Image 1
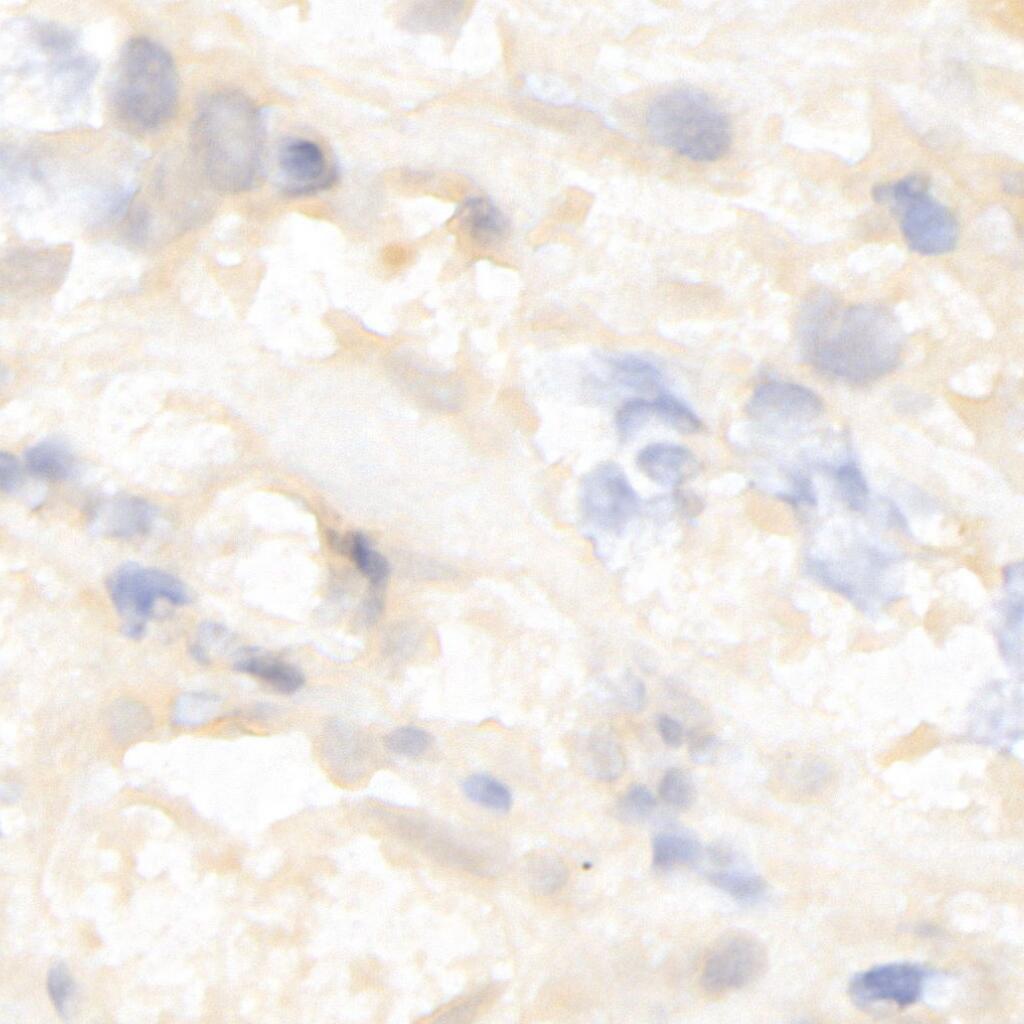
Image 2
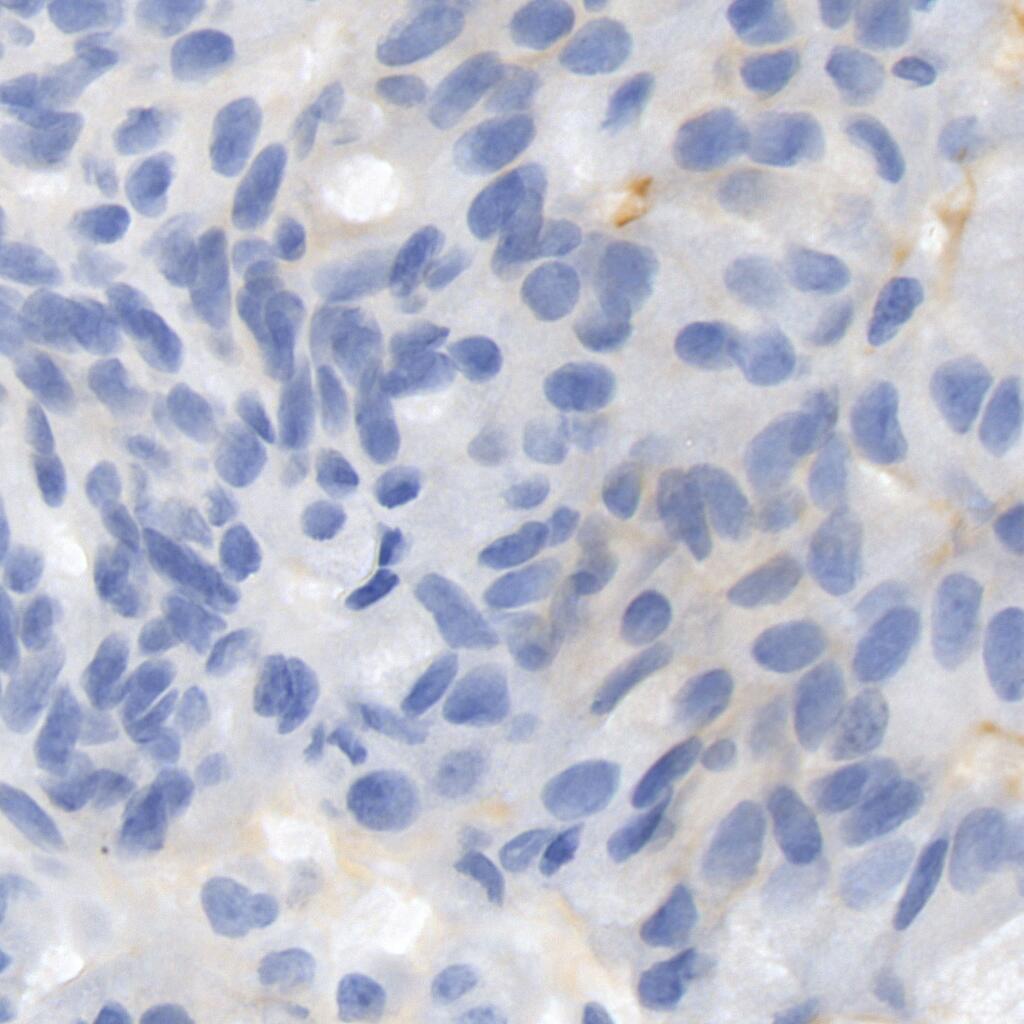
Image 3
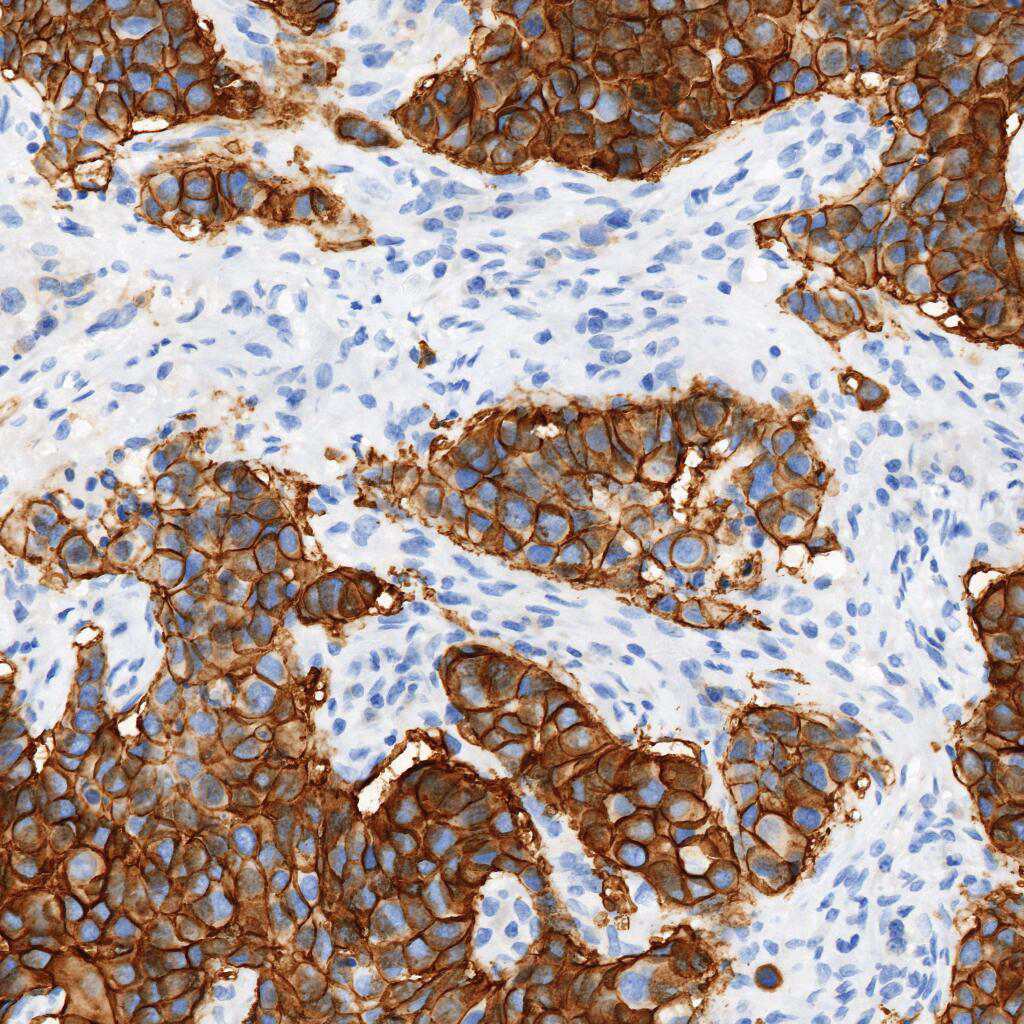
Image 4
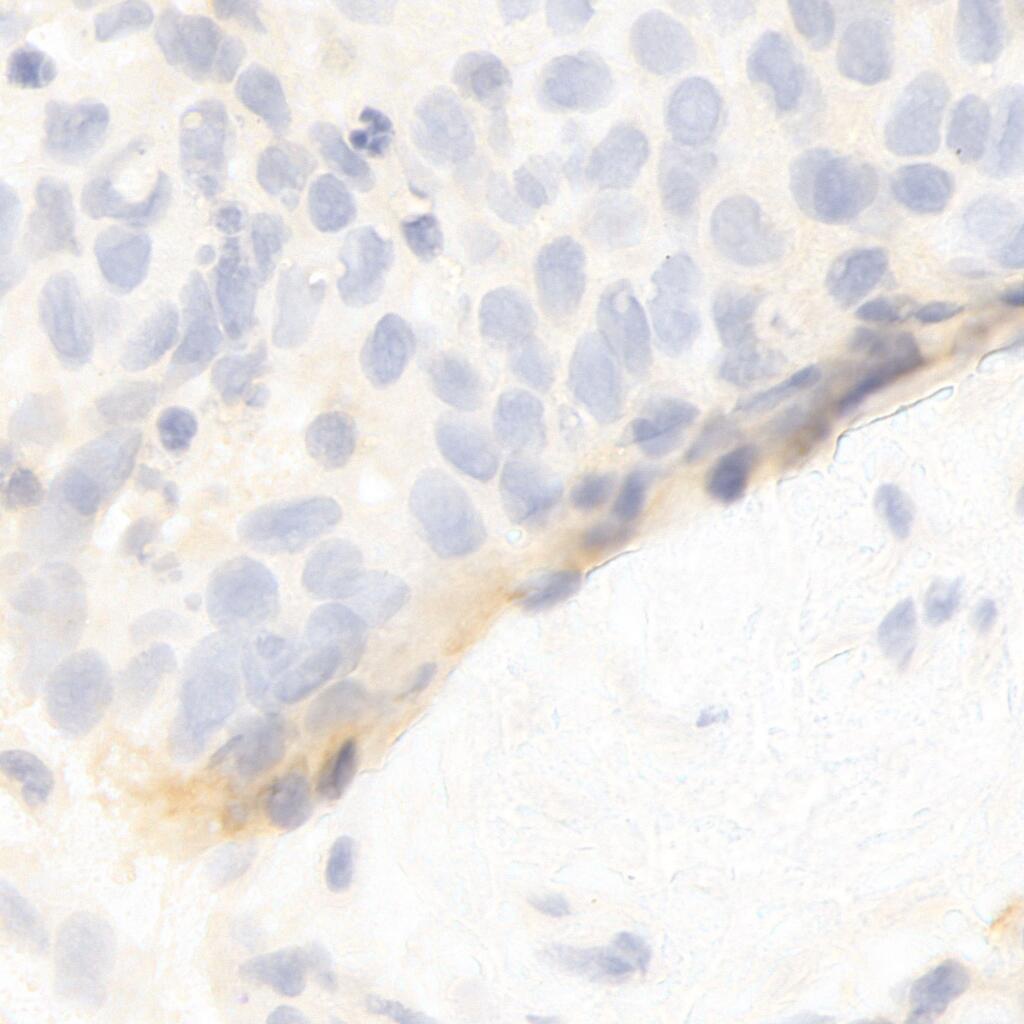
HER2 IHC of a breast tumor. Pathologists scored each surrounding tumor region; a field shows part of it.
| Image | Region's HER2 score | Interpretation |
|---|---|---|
| 1 | 0 | negative |
| 2 | 0 | negative |
| 3 | 3+ | positive |
| 4 | 0 | negative |